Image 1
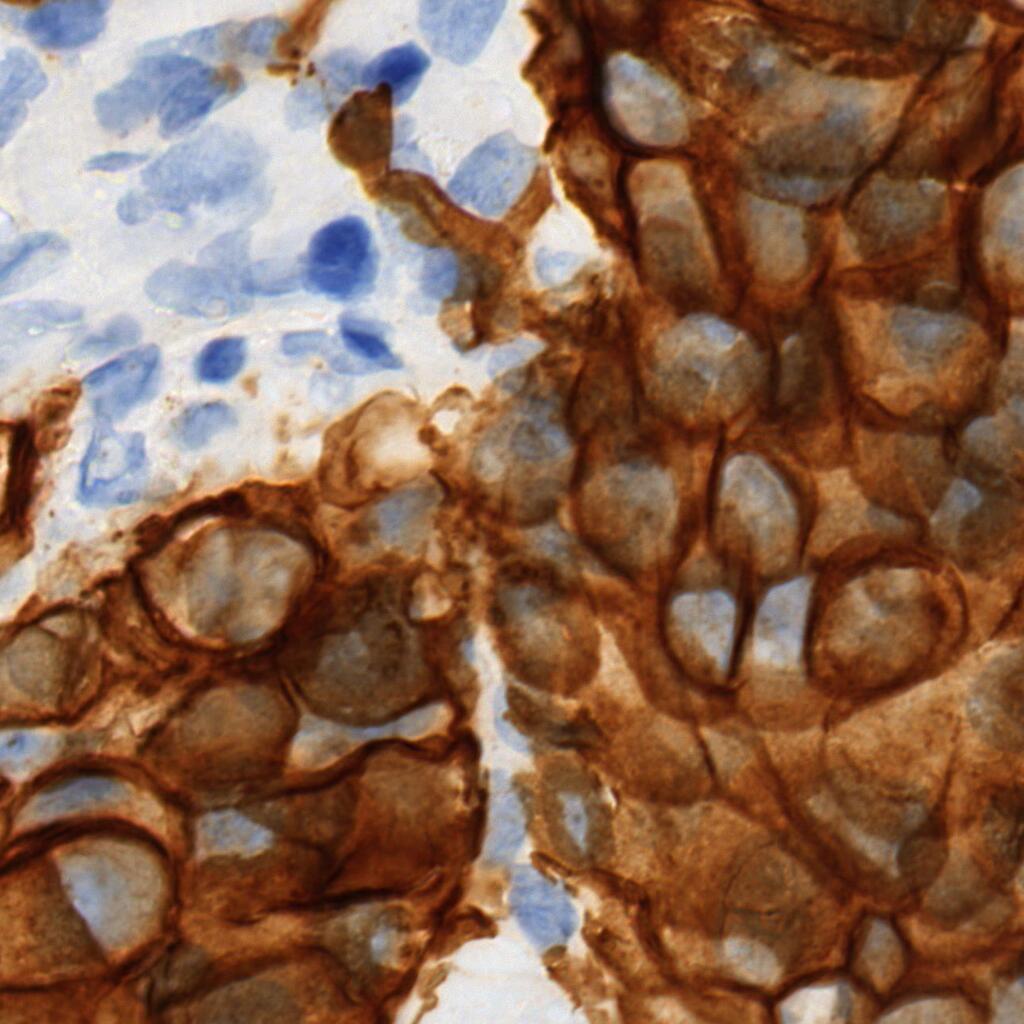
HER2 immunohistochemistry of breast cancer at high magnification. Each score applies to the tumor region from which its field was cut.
HER2 score of the region: 3+
Interpretation: positive
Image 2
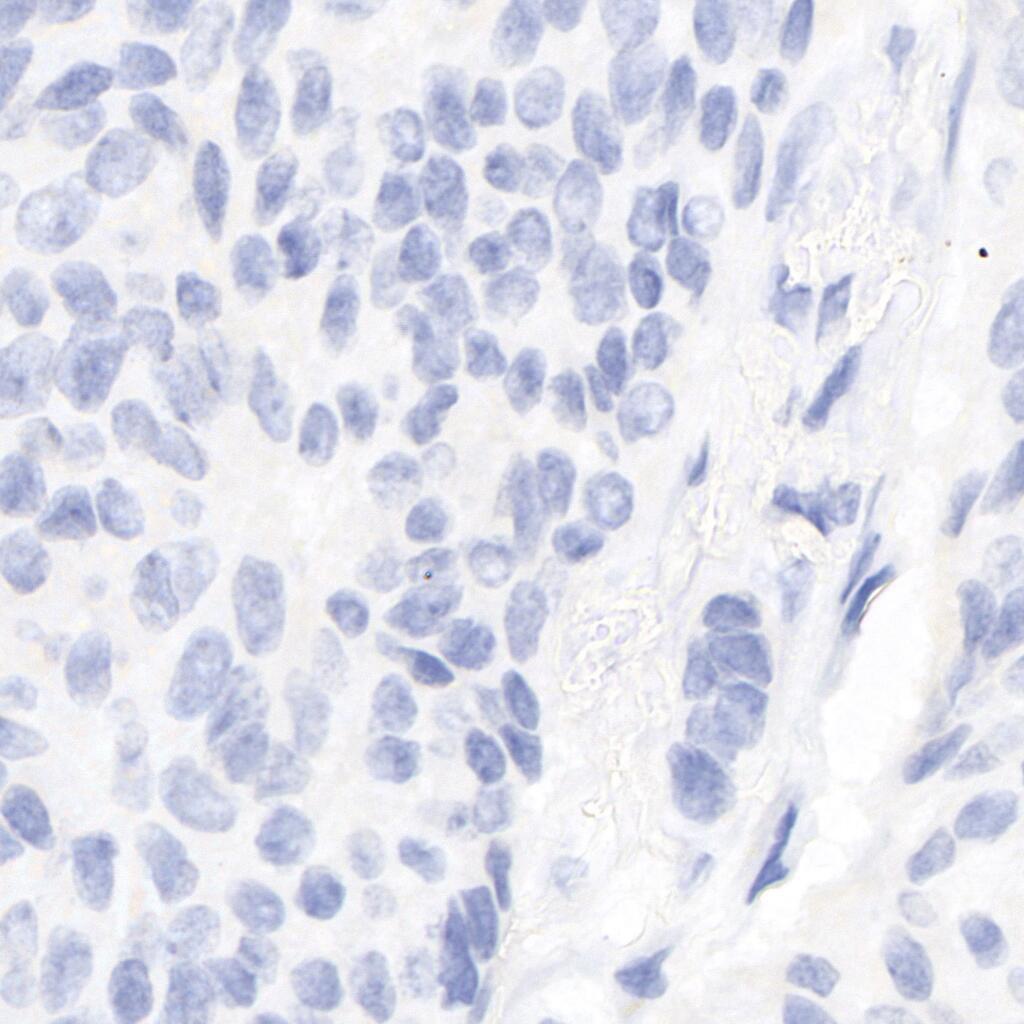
HER2 score of the region: 0
Interpretation: negative
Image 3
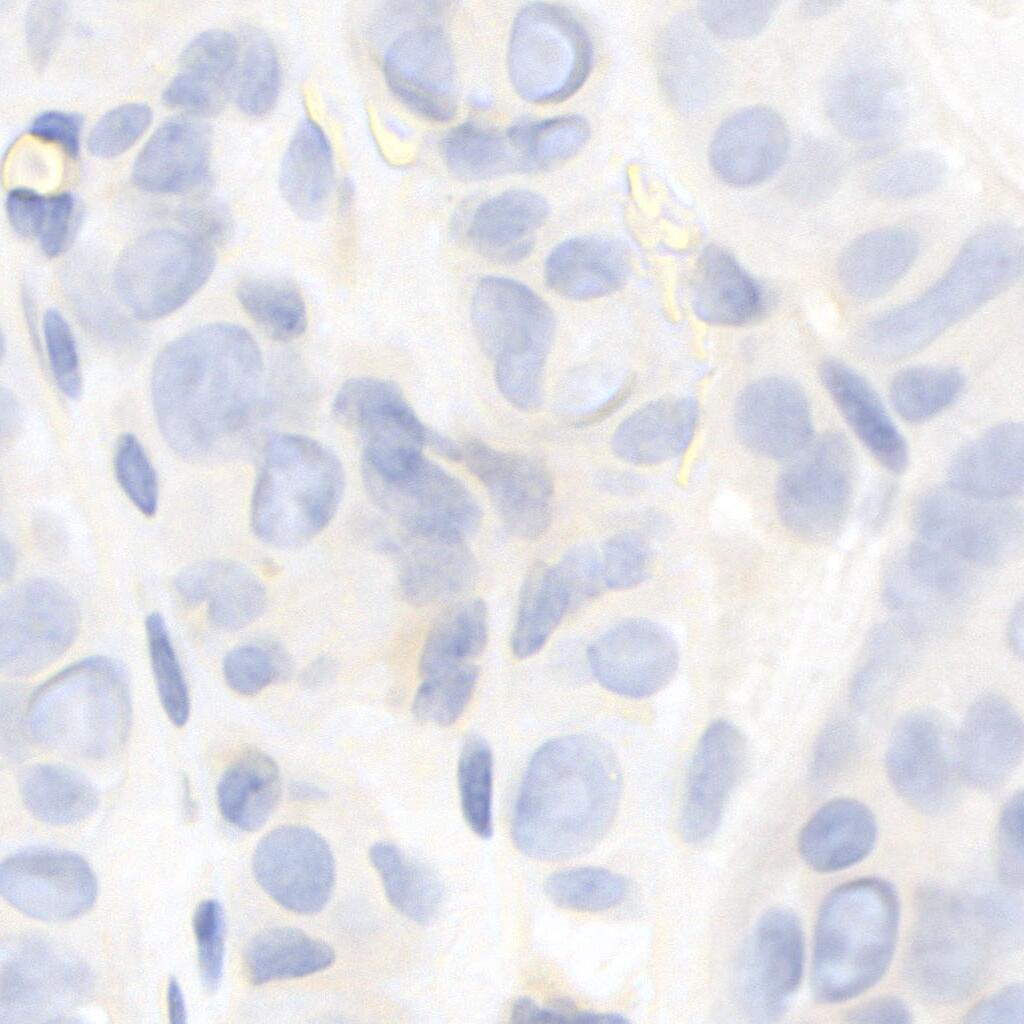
IHC score of the tumor region: 0
Interpretation: negative